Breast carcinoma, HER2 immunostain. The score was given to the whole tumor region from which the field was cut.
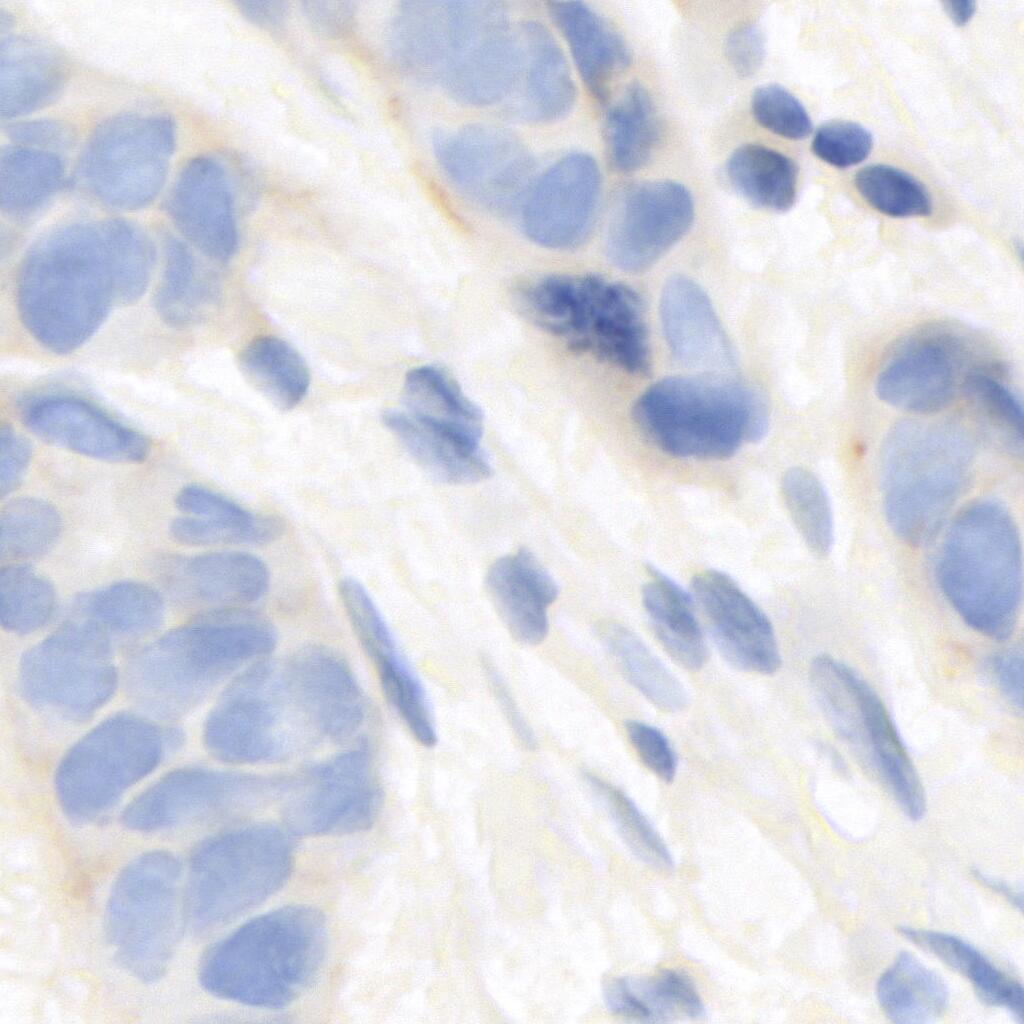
{"region_her2_score": "1+", "interpretation": "negative"}